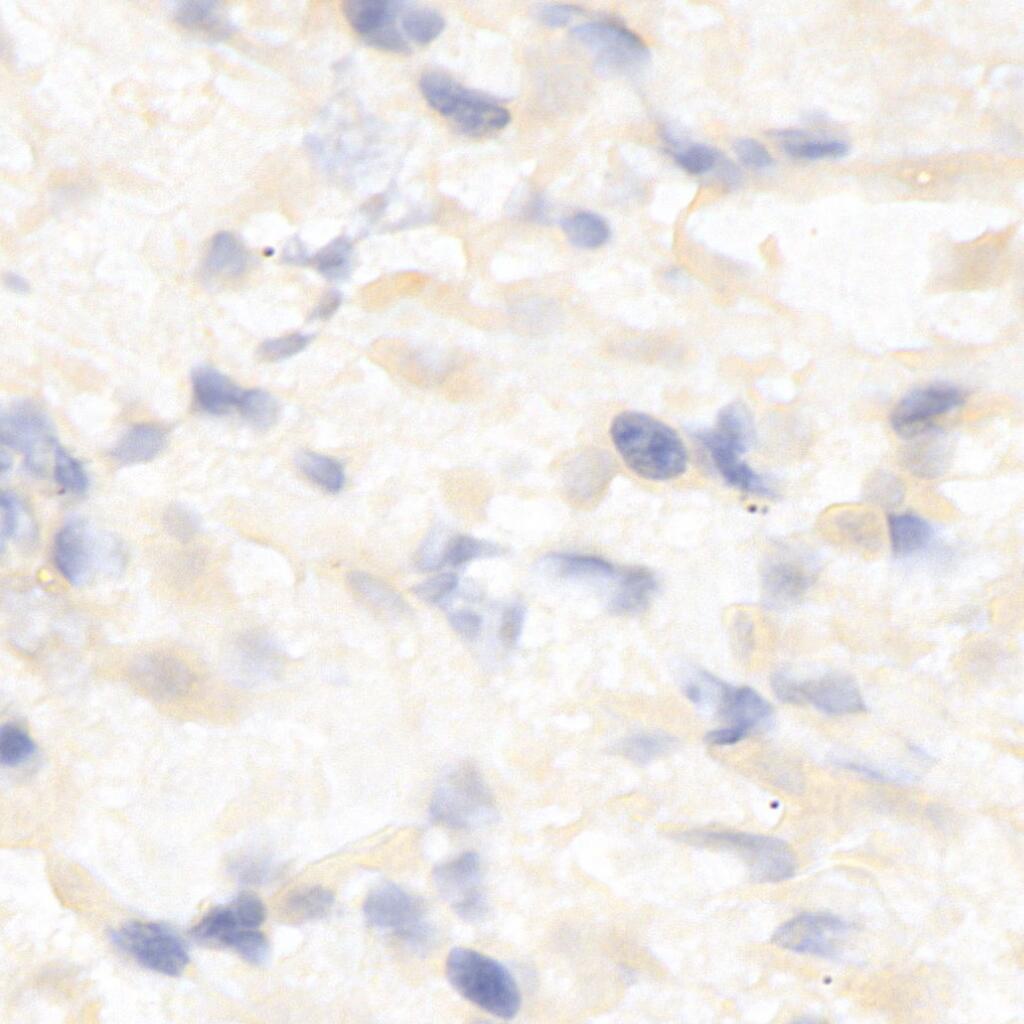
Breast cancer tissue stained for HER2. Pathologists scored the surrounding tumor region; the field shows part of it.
Region's HER2 IHC score: 0
Interpretation: negative